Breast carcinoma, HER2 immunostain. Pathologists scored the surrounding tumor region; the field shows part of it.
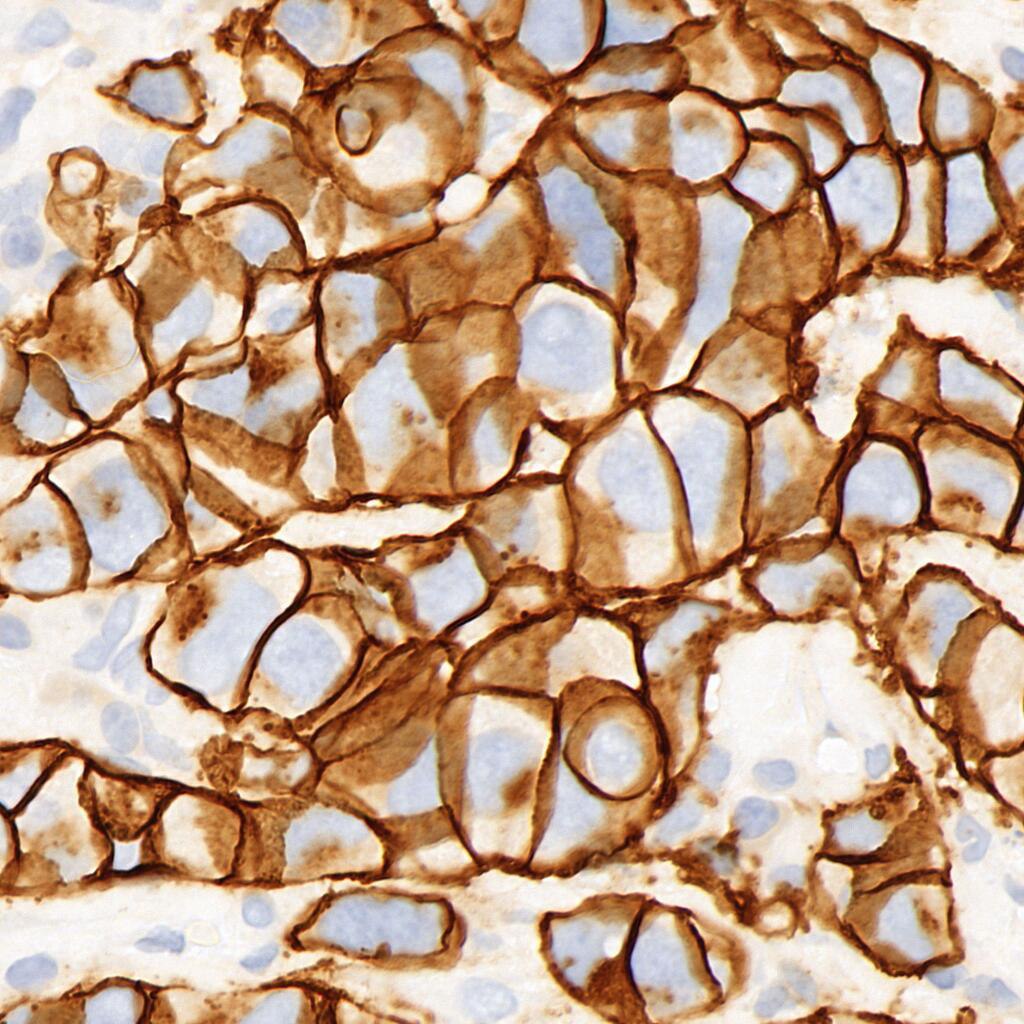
IHC score of the tumor region: 3+ (positive). A patient's HER2 score is read over the whole tumor, not one field.